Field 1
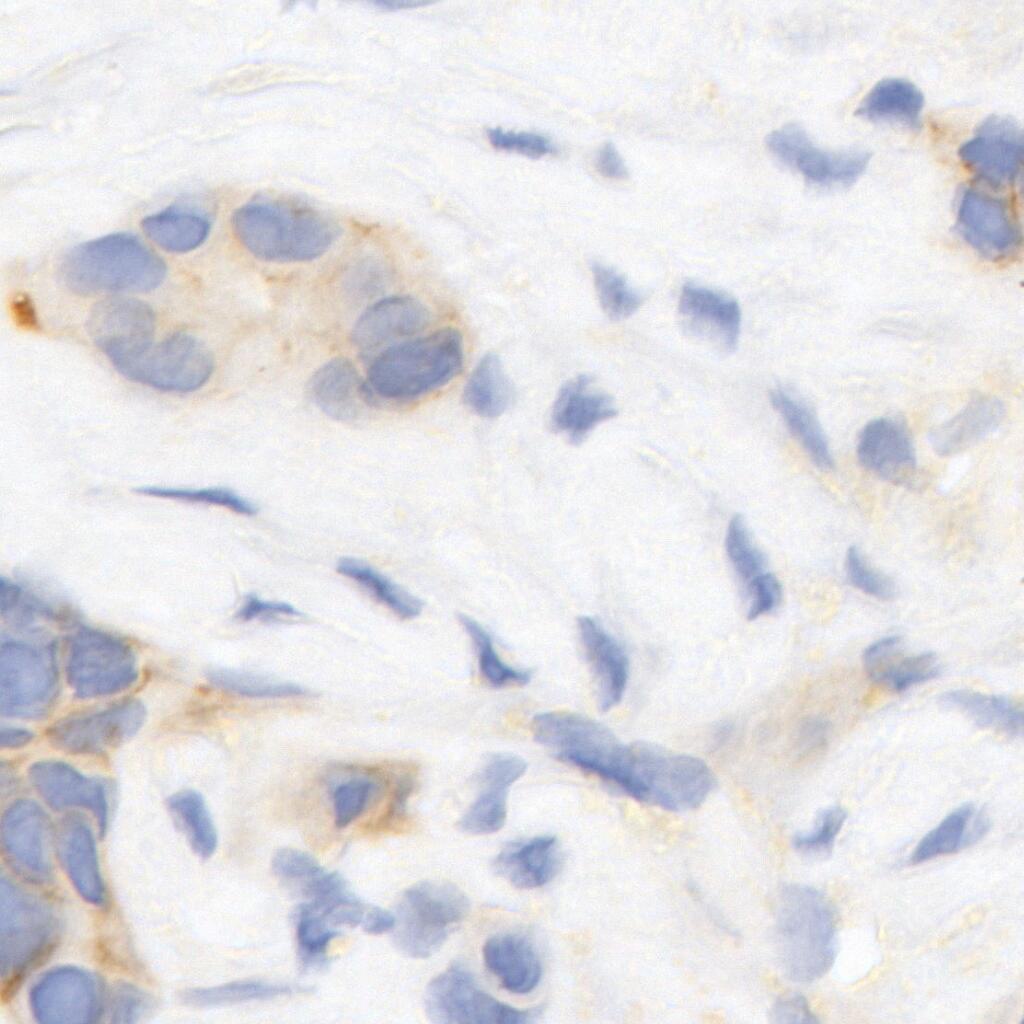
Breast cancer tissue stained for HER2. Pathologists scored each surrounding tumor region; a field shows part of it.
HER2 score of the region: 1+
Interpretation: negative
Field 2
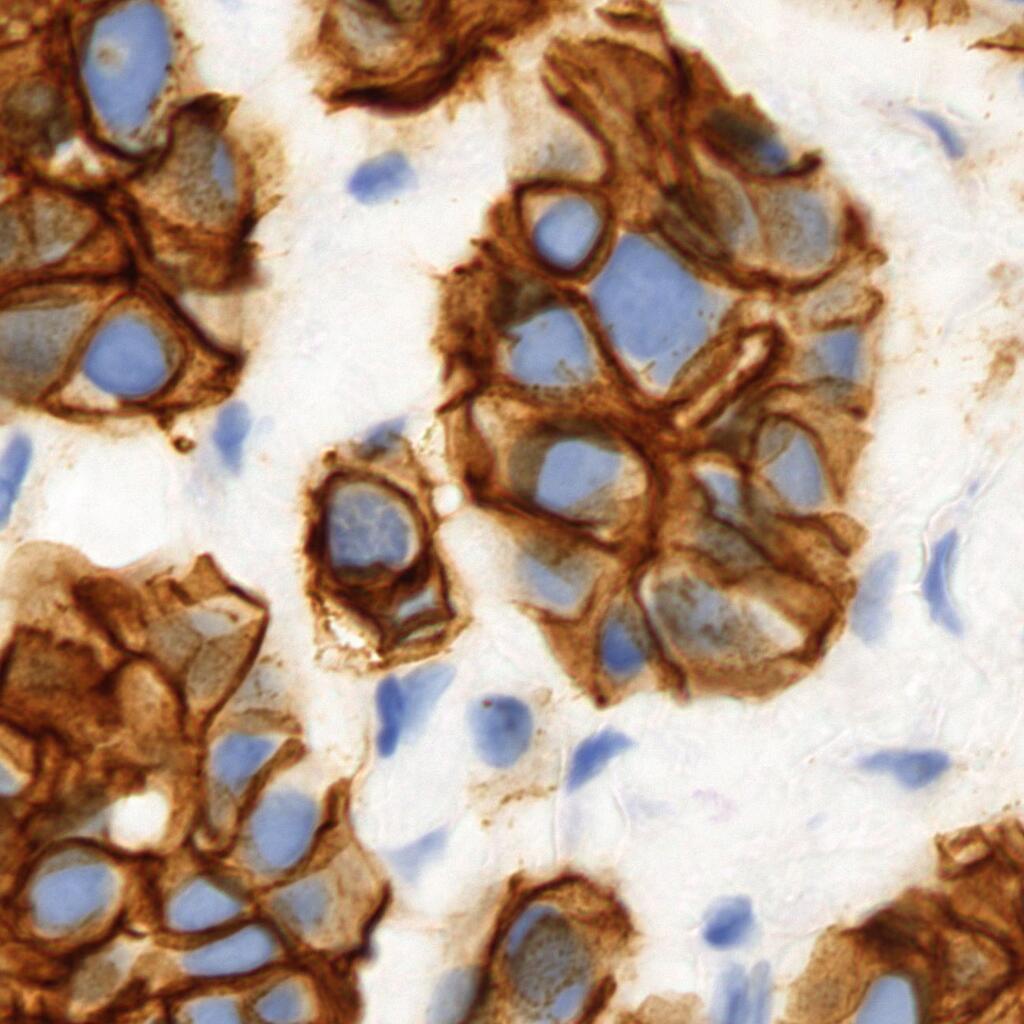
Region's HER2 IHC score: 3+
Interpretation: positive